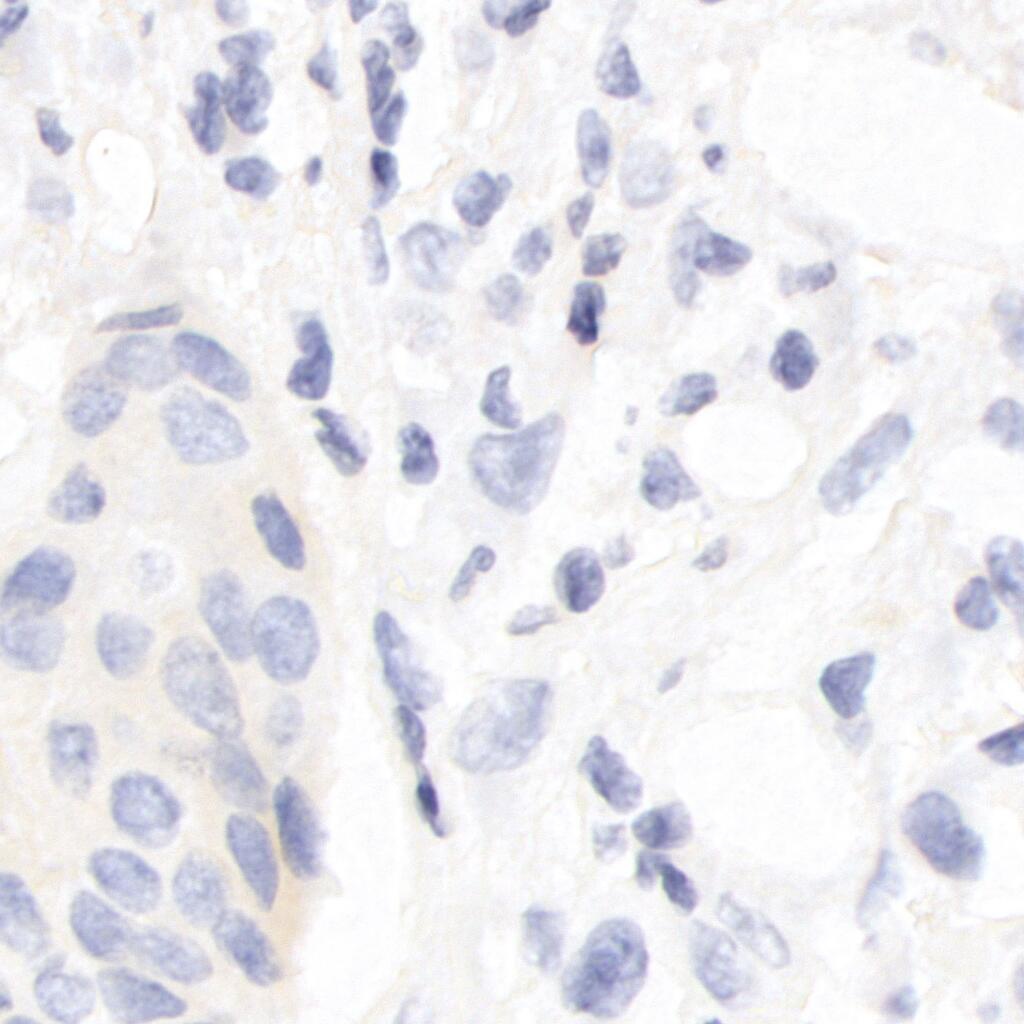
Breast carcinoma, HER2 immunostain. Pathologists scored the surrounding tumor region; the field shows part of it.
HER2 score of the region: 0, negative.